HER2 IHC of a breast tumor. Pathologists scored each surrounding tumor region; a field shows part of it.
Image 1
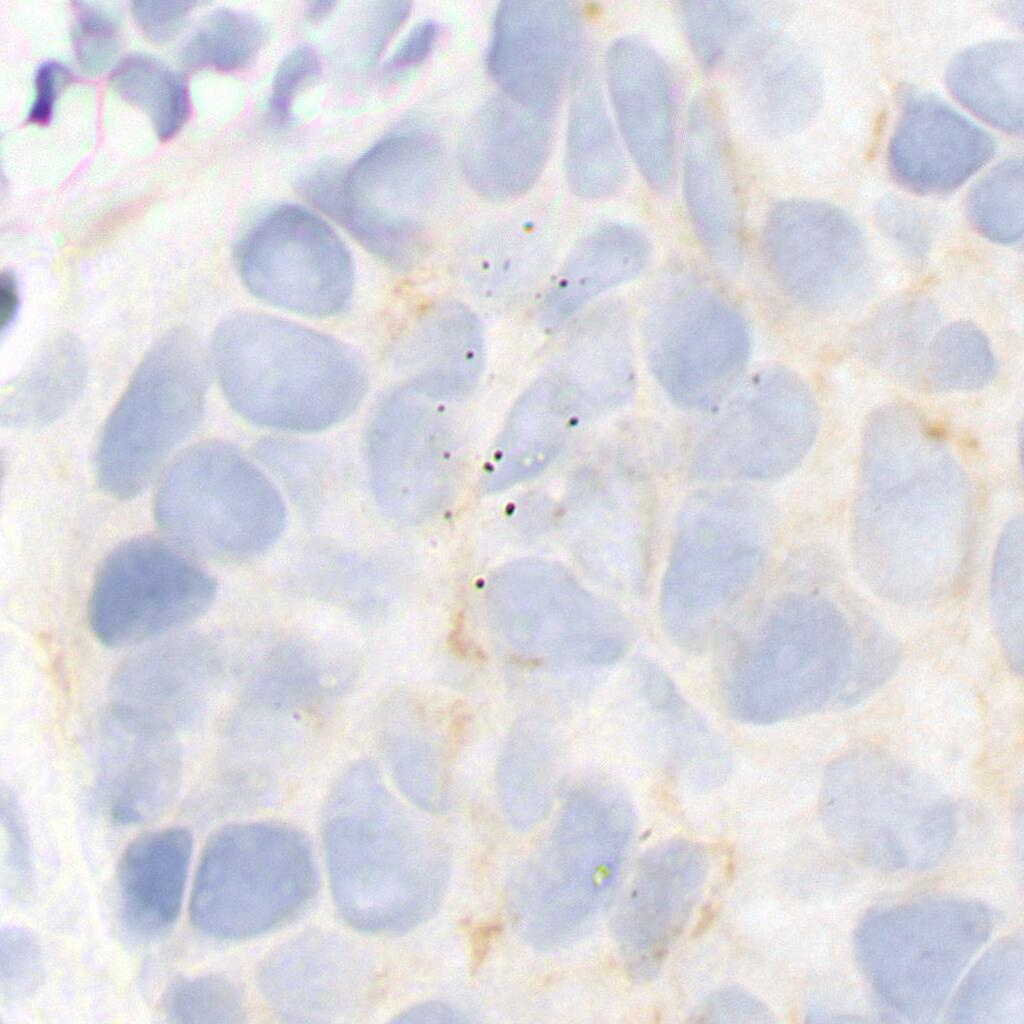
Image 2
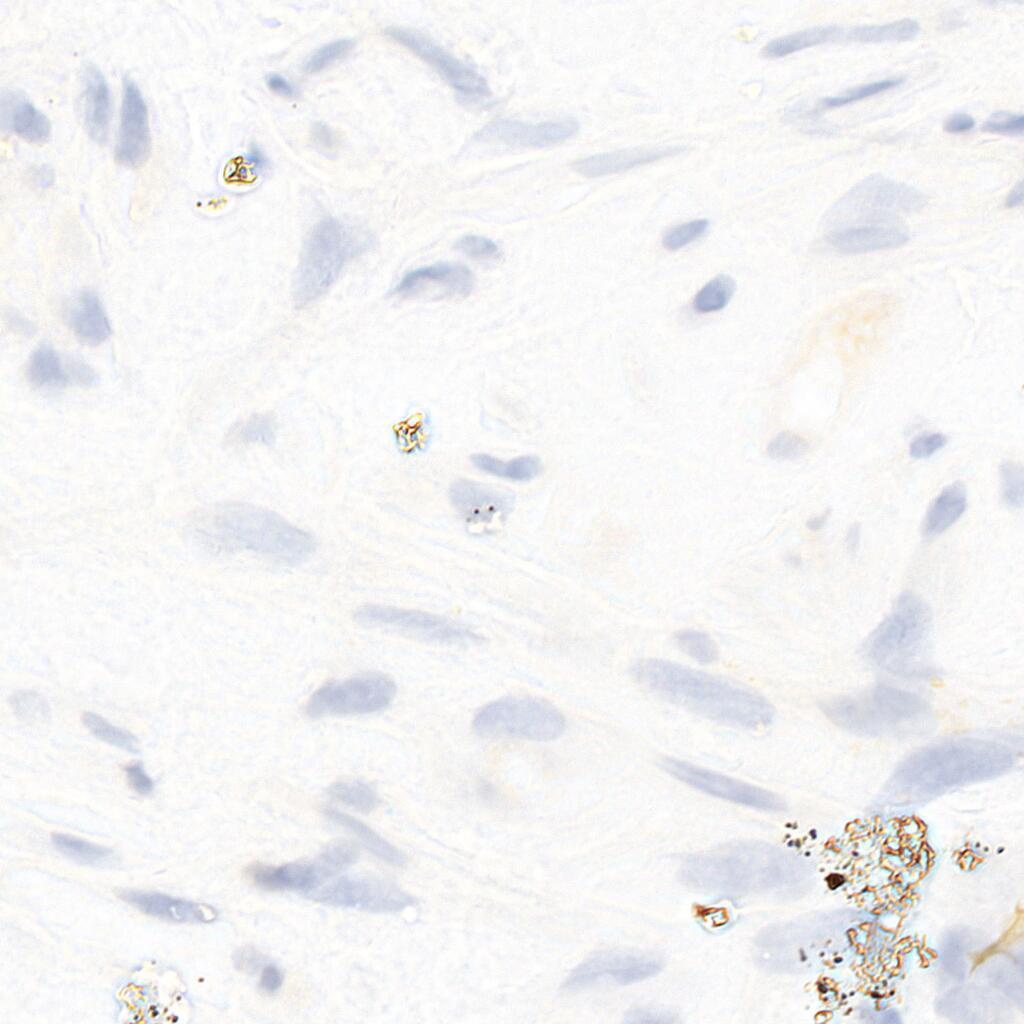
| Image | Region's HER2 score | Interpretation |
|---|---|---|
| 1 | 0 | negative |
| 2 | 0 | negative |